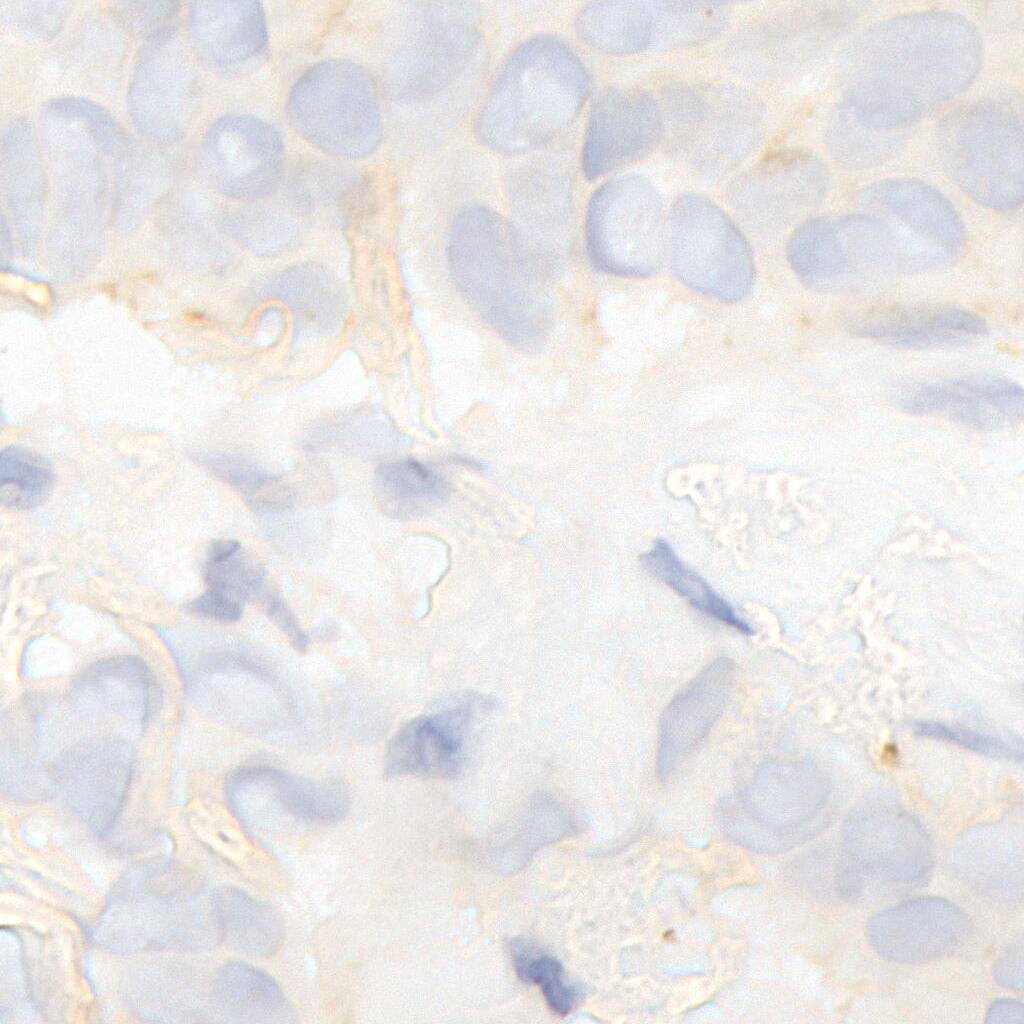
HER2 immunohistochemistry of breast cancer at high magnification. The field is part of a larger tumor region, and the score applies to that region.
HER2 score of the region: 0
Interpretation: negative